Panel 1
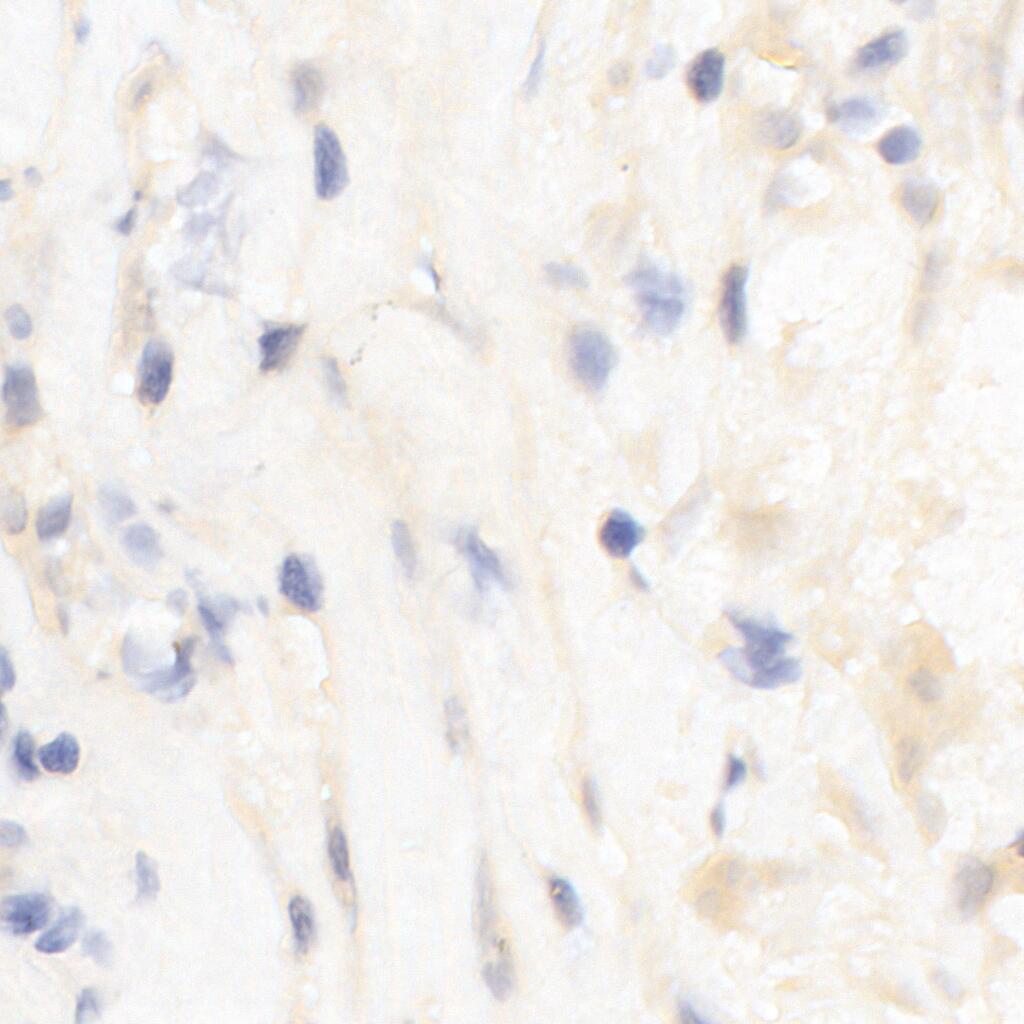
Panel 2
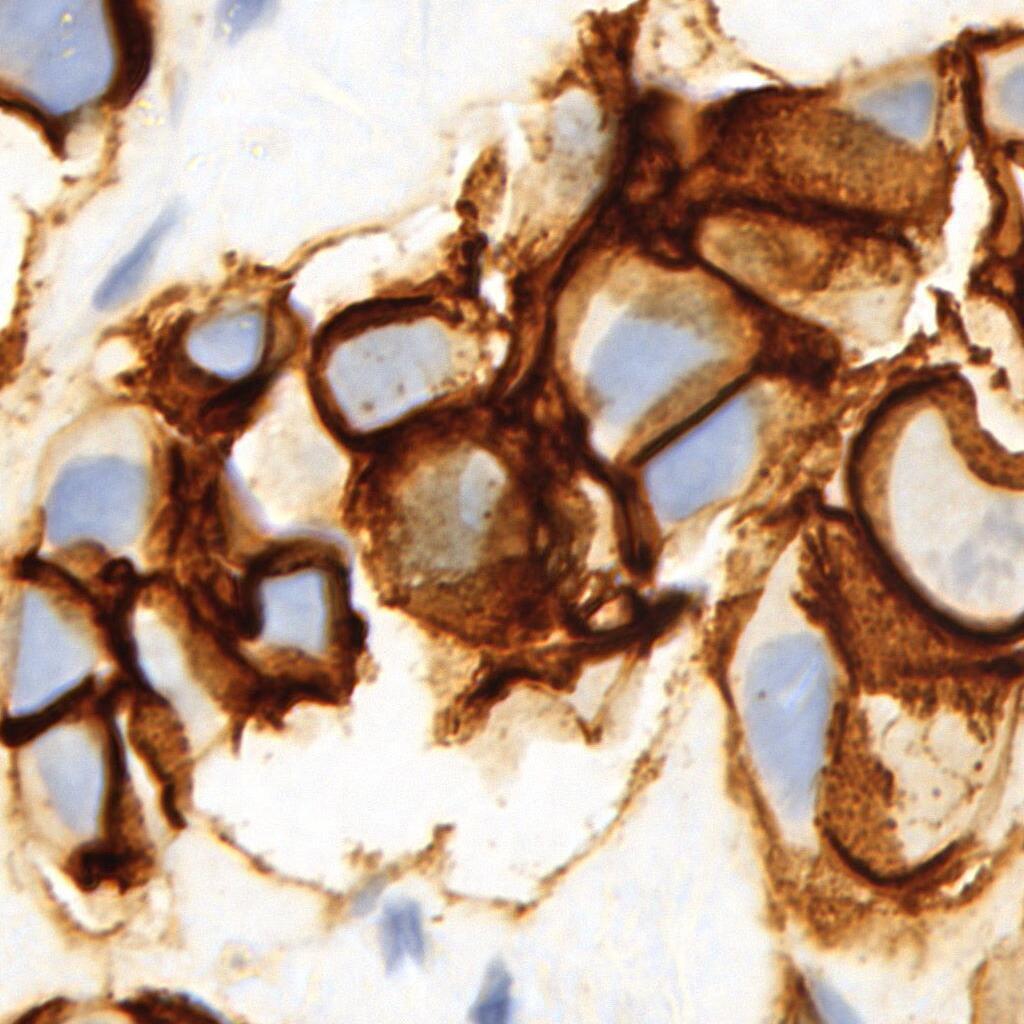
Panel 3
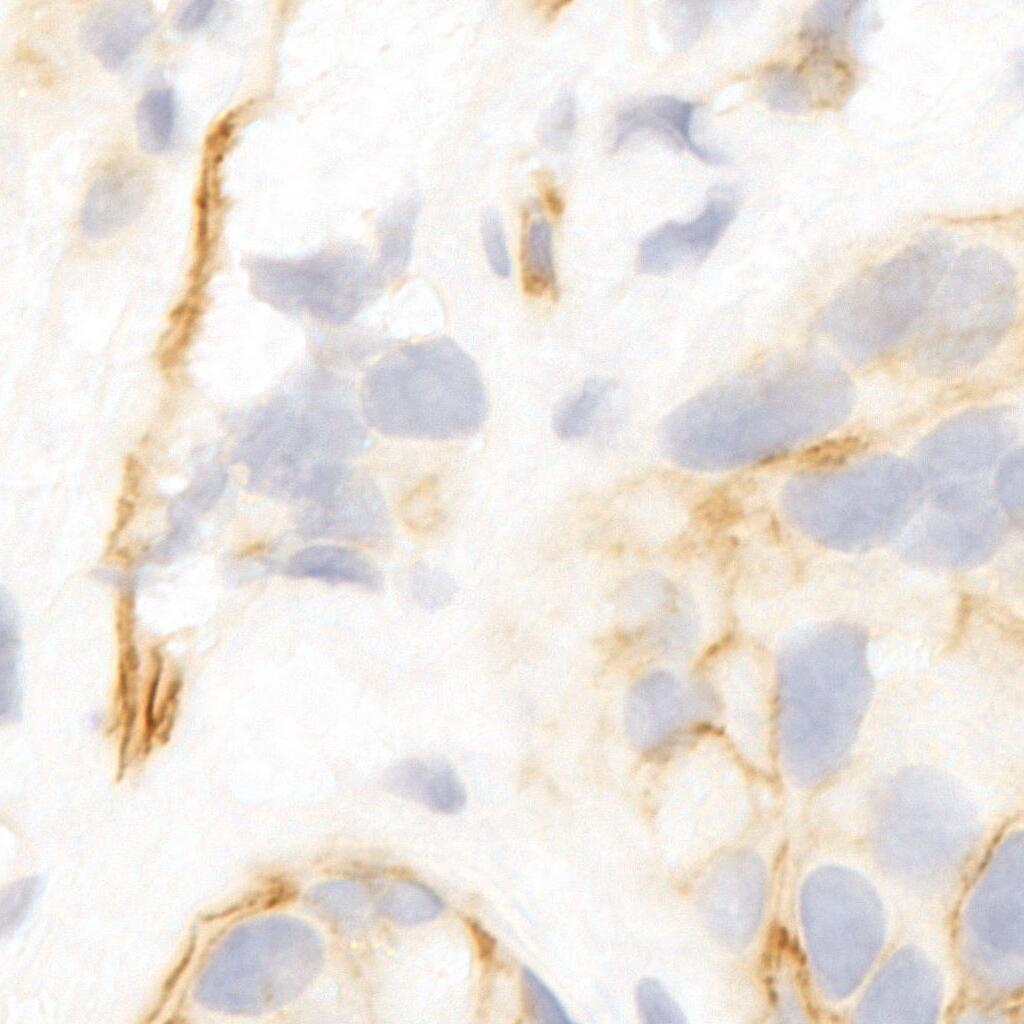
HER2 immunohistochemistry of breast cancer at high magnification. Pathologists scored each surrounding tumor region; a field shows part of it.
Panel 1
Region's HER2 IHC score: 0
Interpretation: negative
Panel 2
HER2 score of the region: 3+
Interpretation: positive
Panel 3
Region's HER2 IHC score: 1+
Interpretation: negative